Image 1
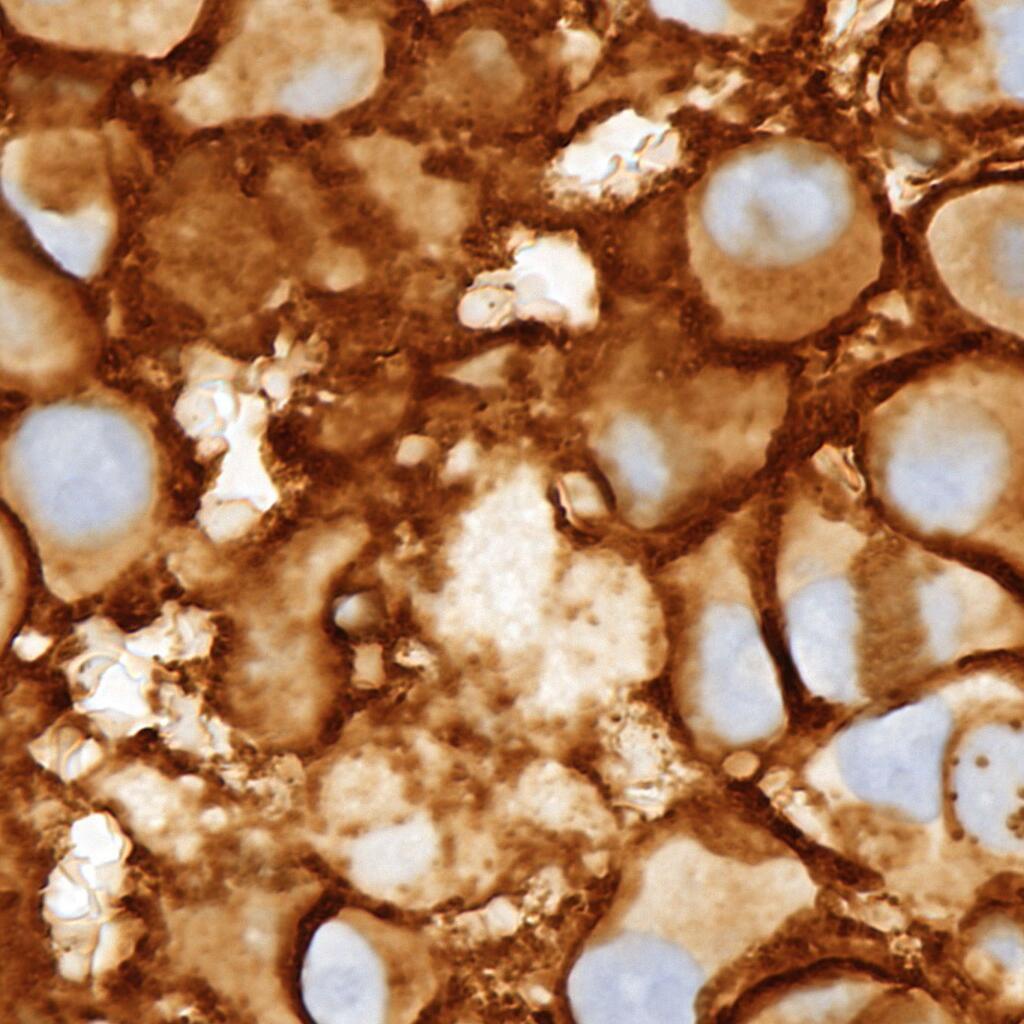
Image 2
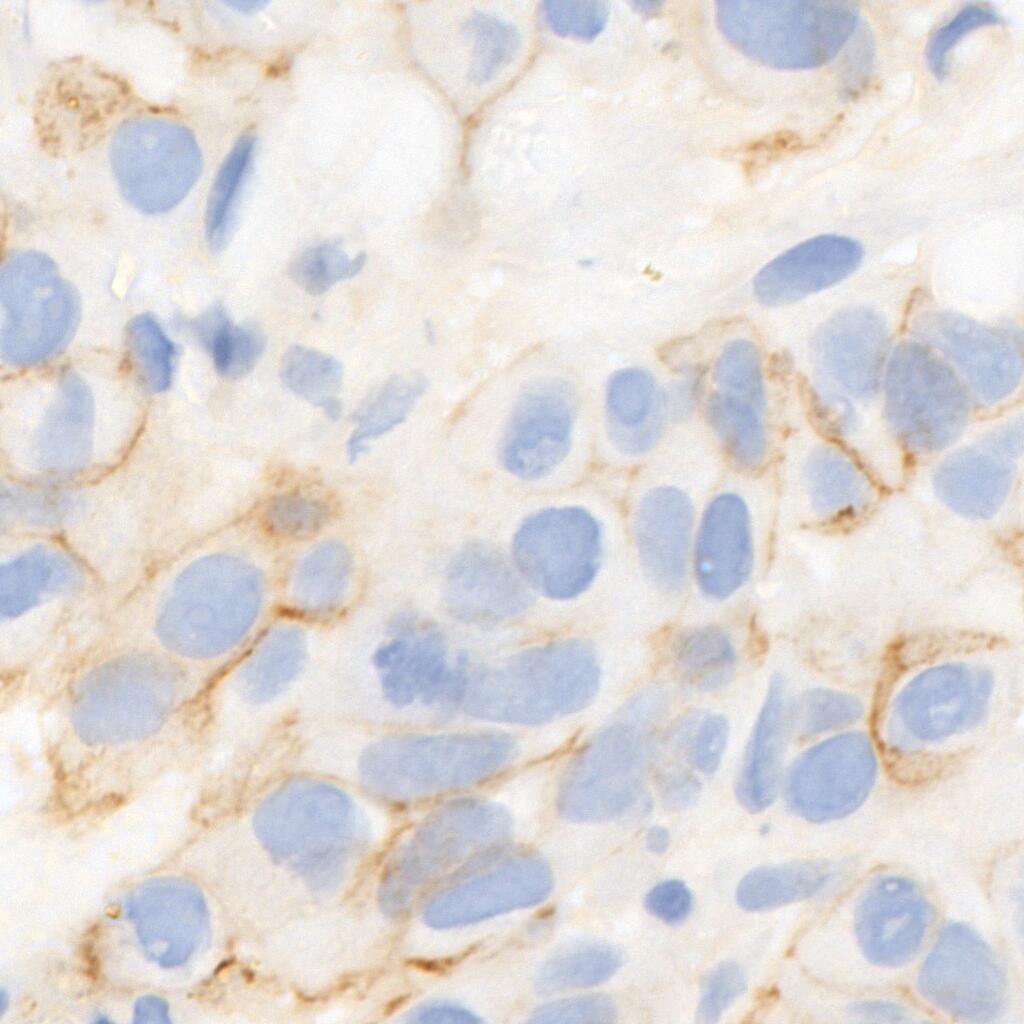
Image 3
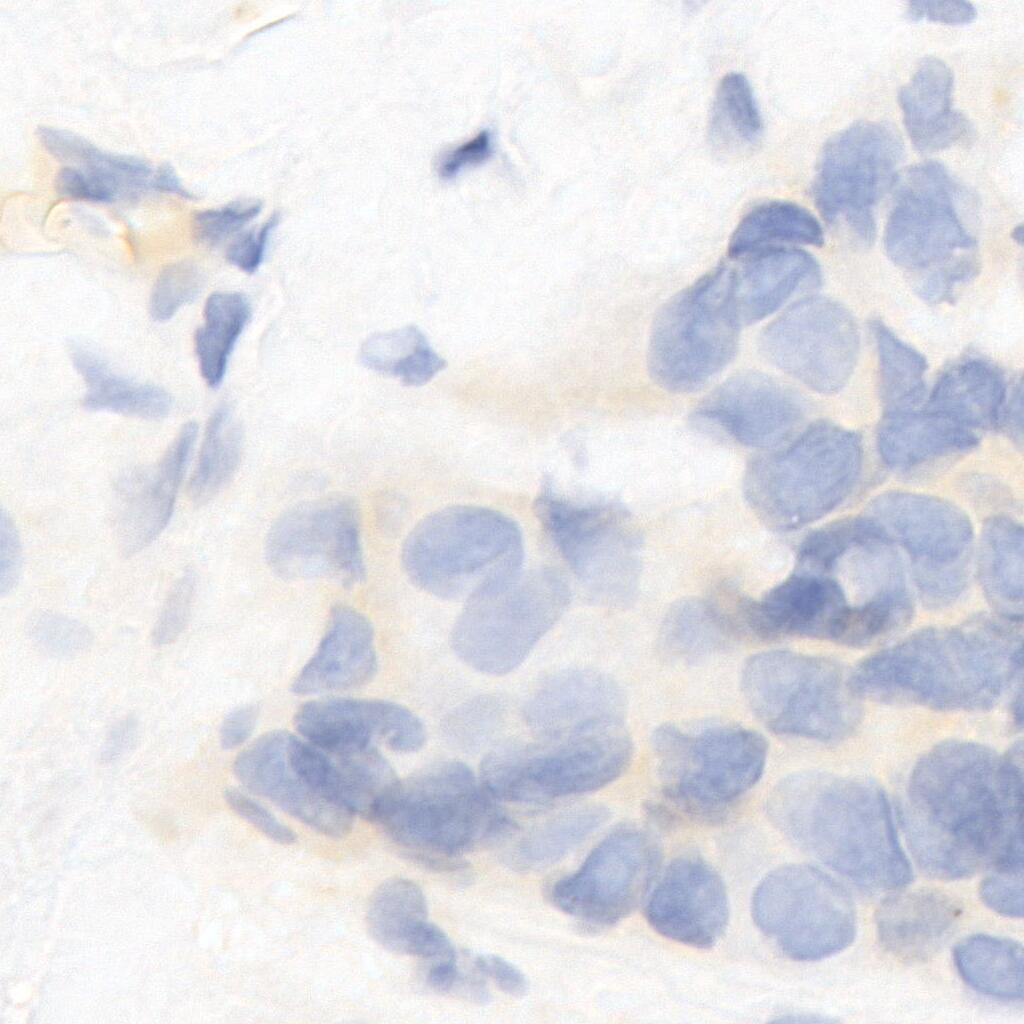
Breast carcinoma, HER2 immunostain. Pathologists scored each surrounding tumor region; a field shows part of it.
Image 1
{"region_her2_ihc_score": "3+", "interpretation": "positive"}
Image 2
{"region_her2_ihc_score": "1+", "interpretation": "negative"}
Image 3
{"region_her2_score": "0", "interpretation": "negative"}